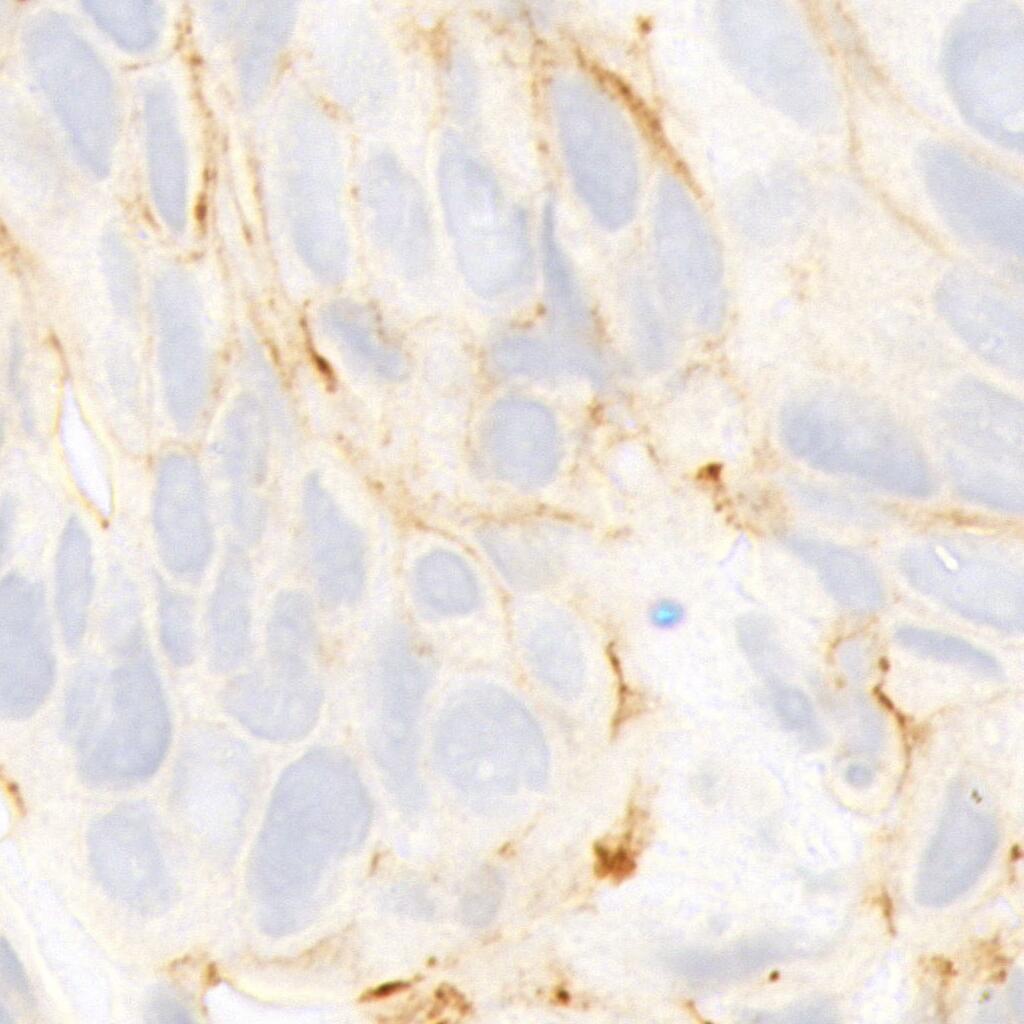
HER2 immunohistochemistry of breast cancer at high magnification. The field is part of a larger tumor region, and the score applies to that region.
The region scores 1+, which is negative.